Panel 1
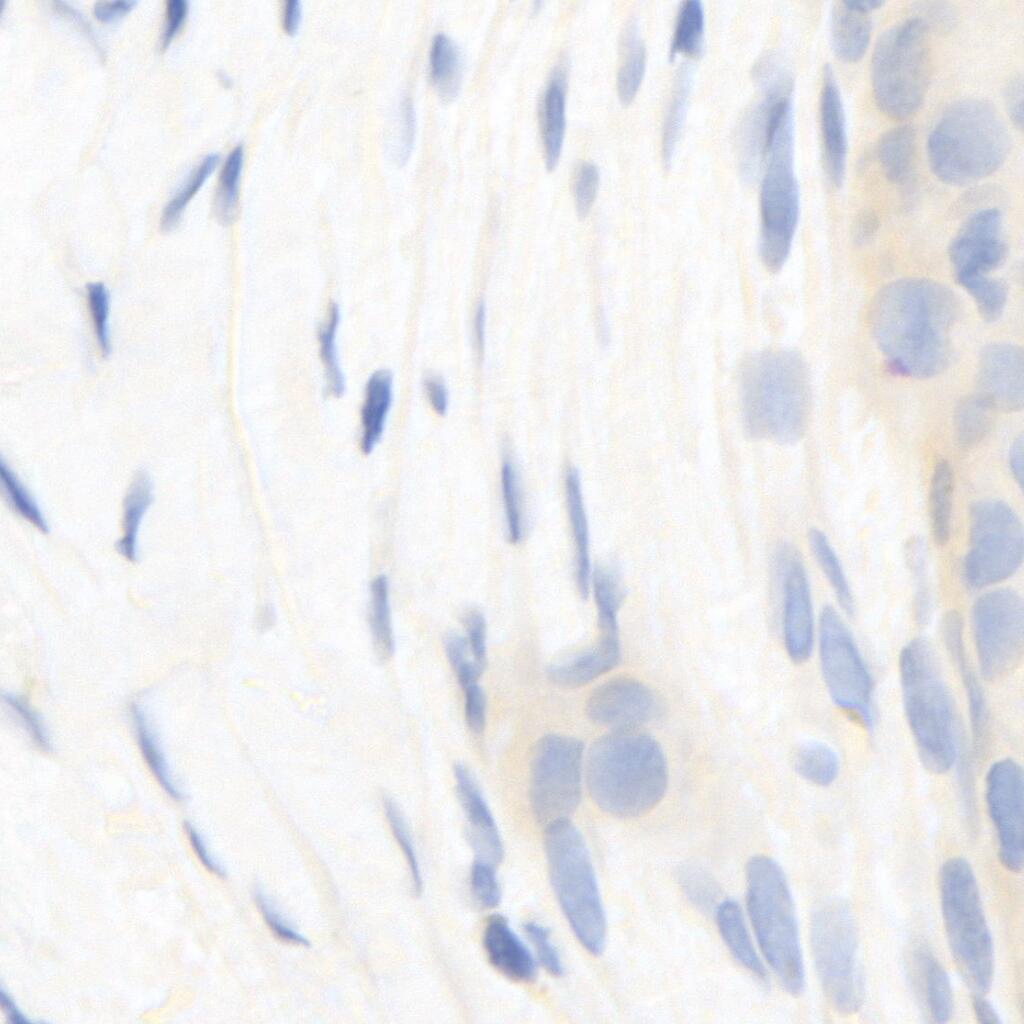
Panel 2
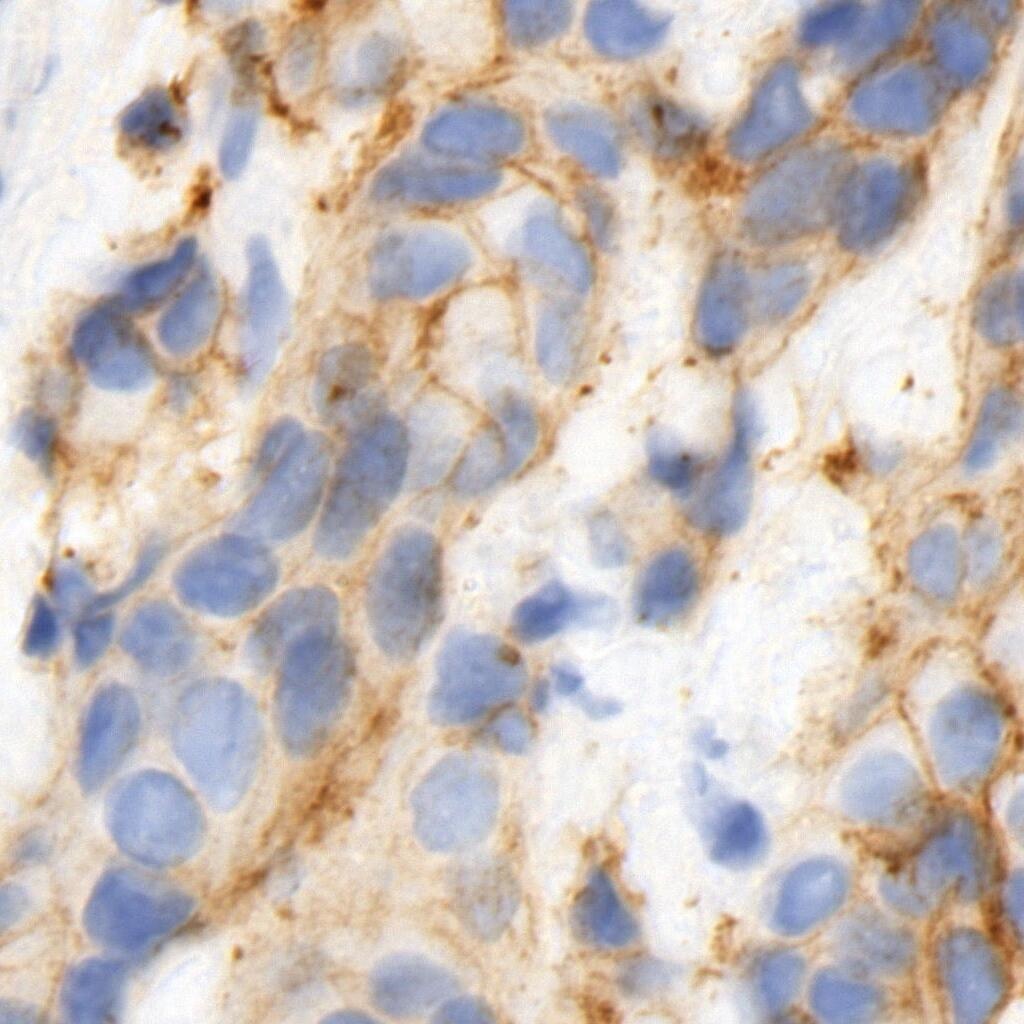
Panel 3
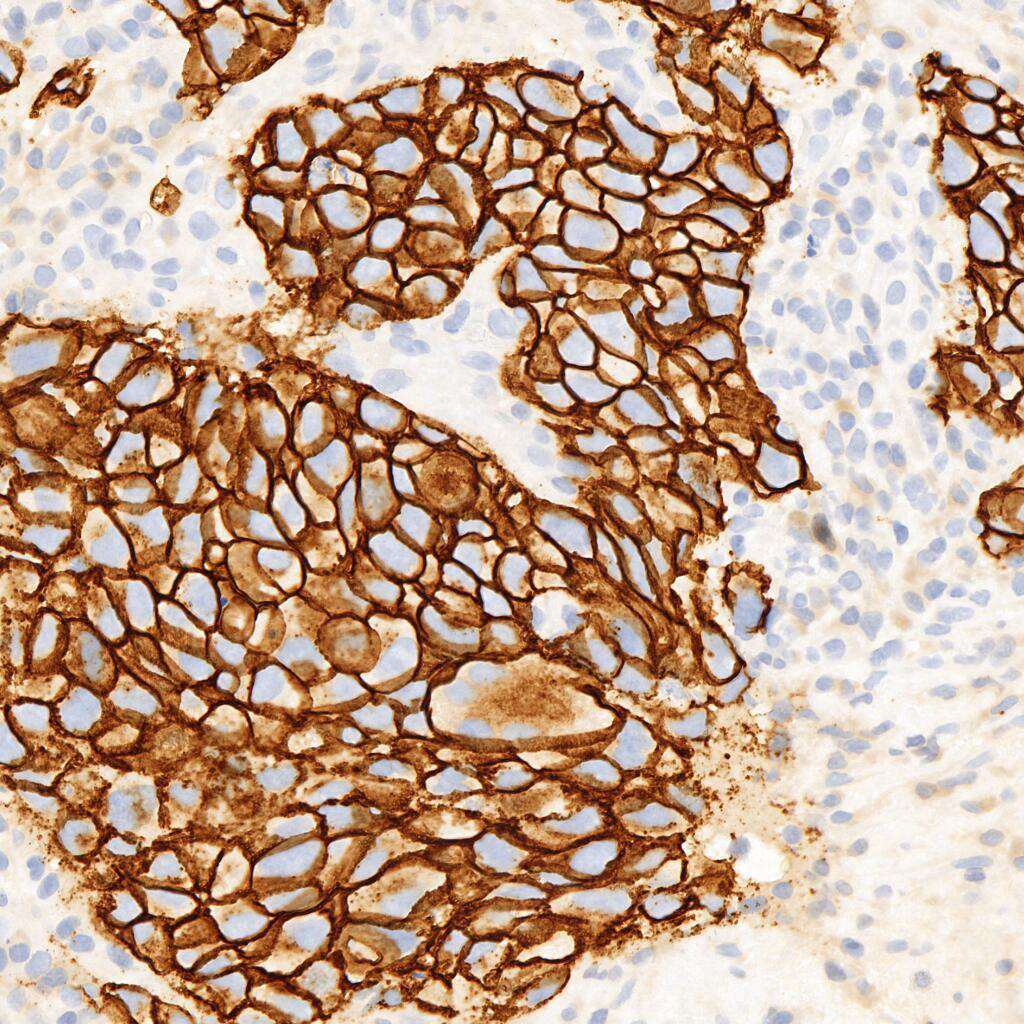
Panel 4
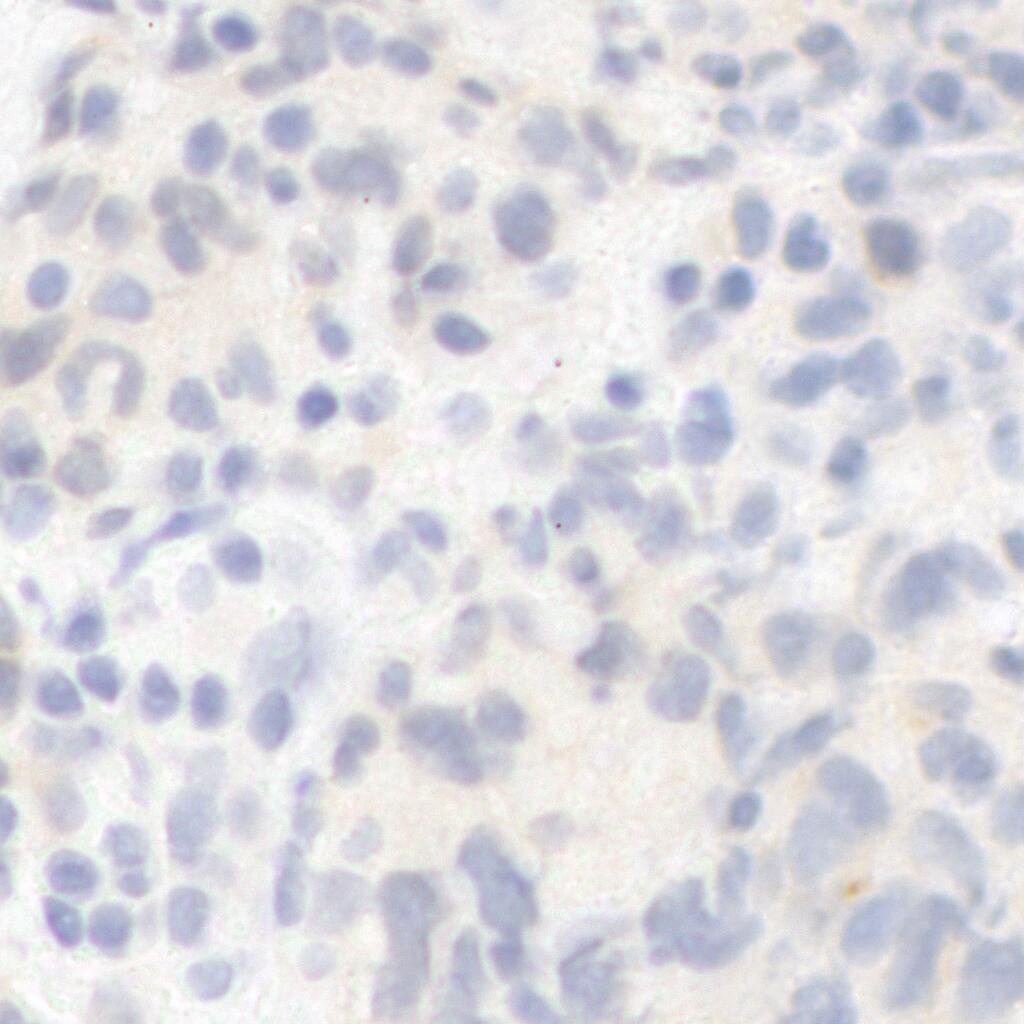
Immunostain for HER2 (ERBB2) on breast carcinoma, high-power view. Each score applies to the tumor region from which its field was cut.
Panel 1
{"region_her2_ihc_score": "0", "interpretation": "negative"}
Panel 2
{"region_her2_score": "2+", "interpretation": "equivocal"}
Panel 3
{"region_her2_ihc_score": "3+", "interpretation": "positive"}
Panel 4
{"region_her2_score": "0", "interpretation": "negative"}